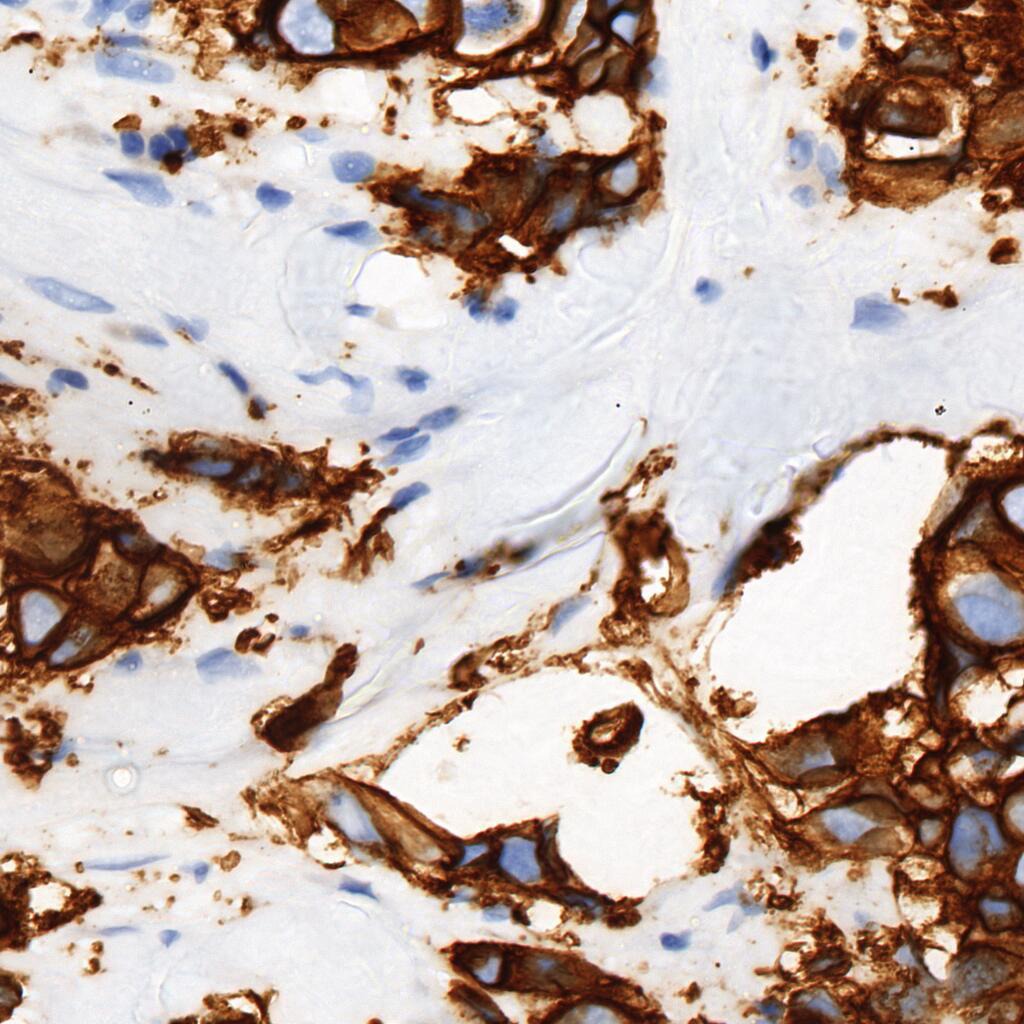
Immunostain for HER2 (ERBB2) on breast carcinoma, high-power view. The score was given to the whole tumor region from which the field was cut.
The region scores 3+, which is positive.